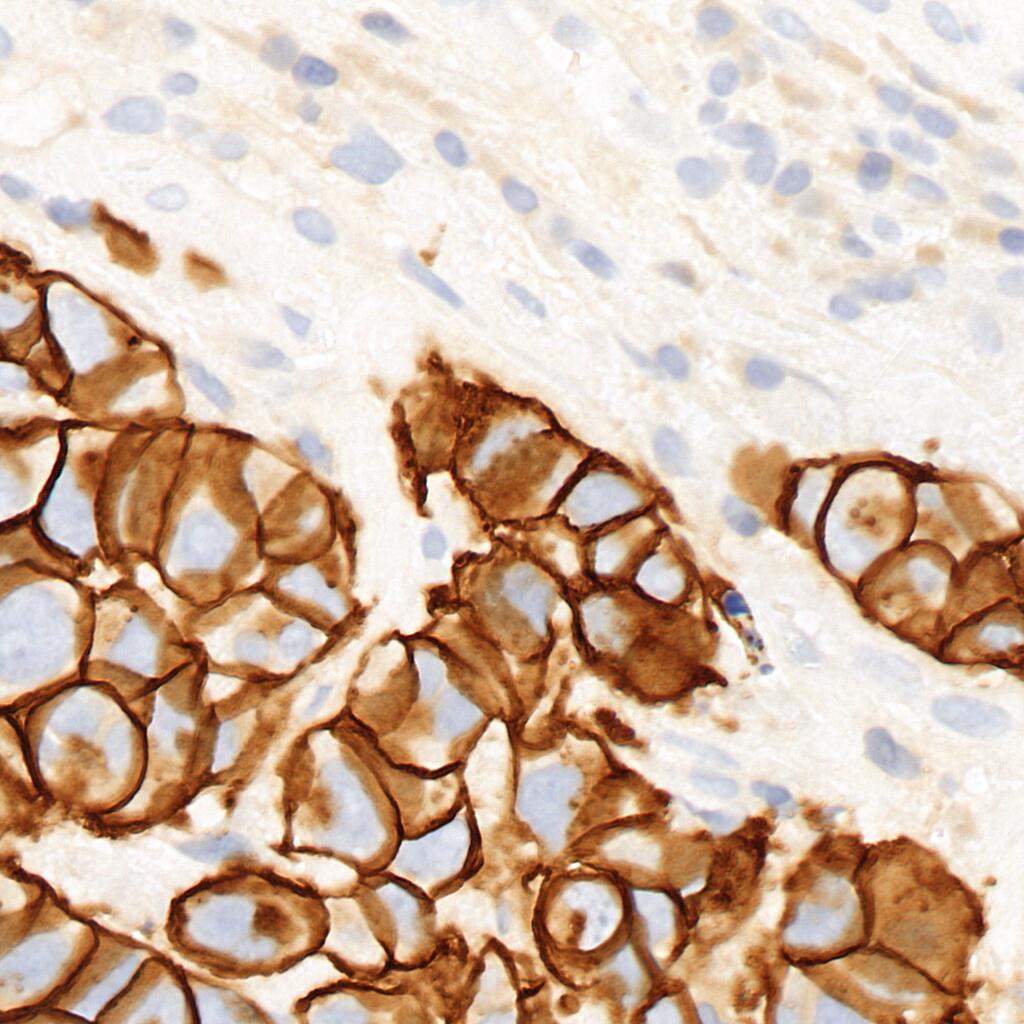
Breast carcinoma, HER2 immunostain.
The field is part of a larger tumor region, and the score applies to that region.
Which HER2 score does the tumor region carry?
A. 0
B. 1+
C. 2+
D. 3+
D. 3+